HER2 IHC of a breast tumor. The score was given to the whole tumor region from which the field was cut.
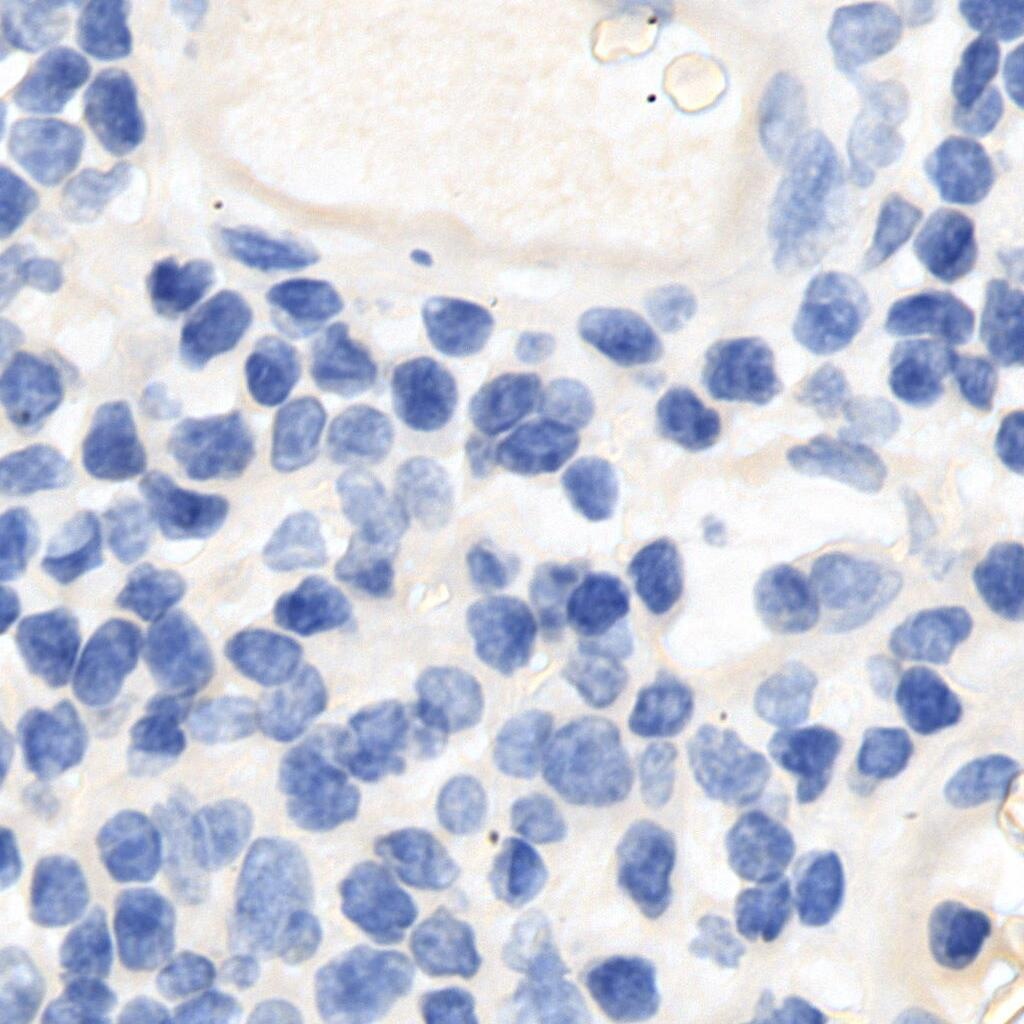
Region's HER2 IHC score: 0, negative.